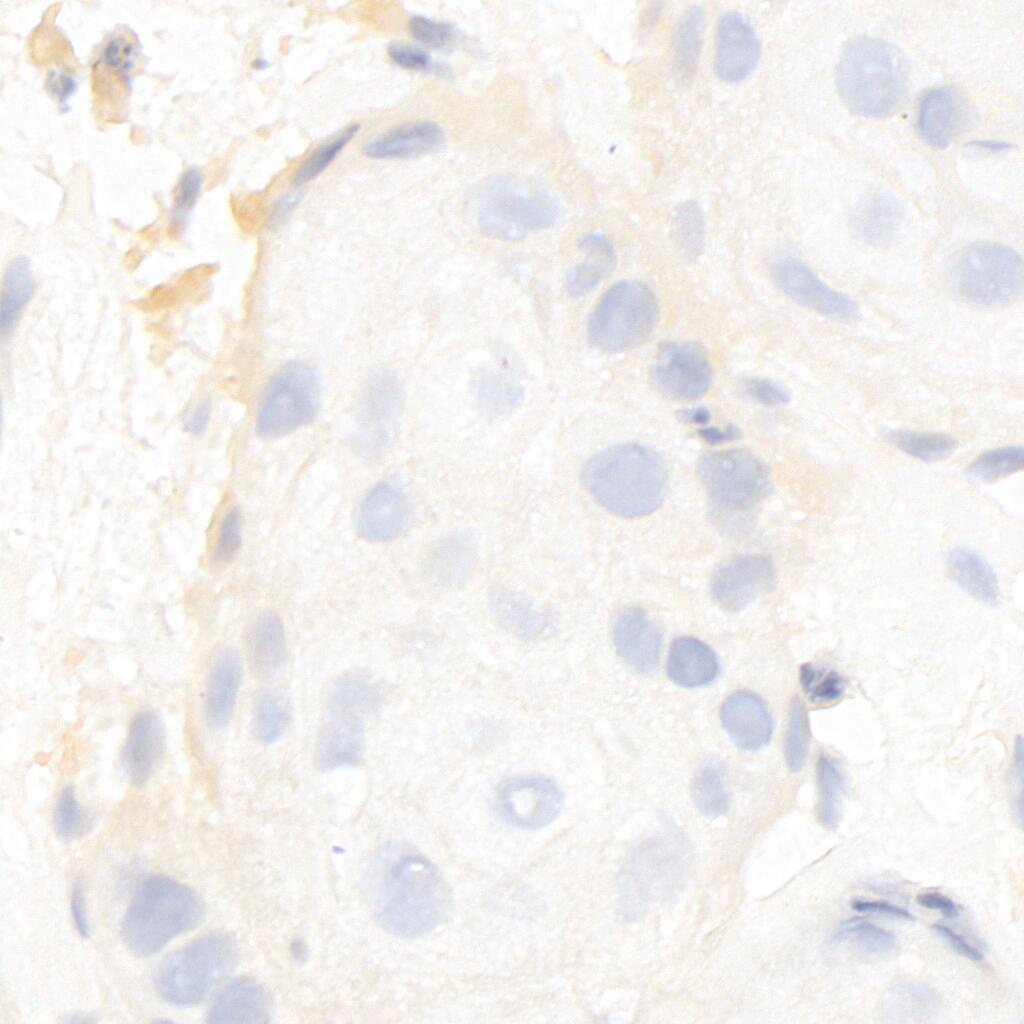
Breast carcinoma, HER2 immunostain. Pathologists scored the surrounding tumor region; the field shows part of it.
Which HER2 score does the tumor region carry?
HER2 score of the region: 0, negative.